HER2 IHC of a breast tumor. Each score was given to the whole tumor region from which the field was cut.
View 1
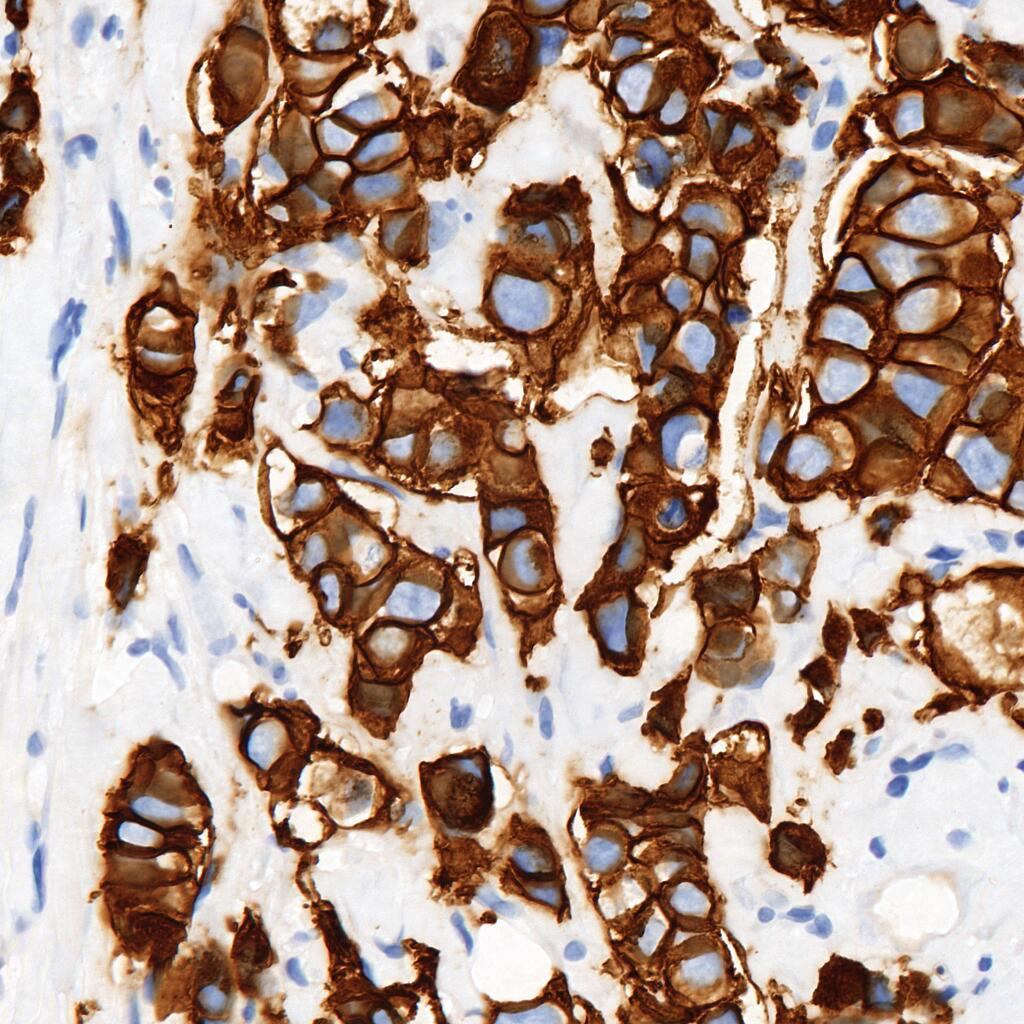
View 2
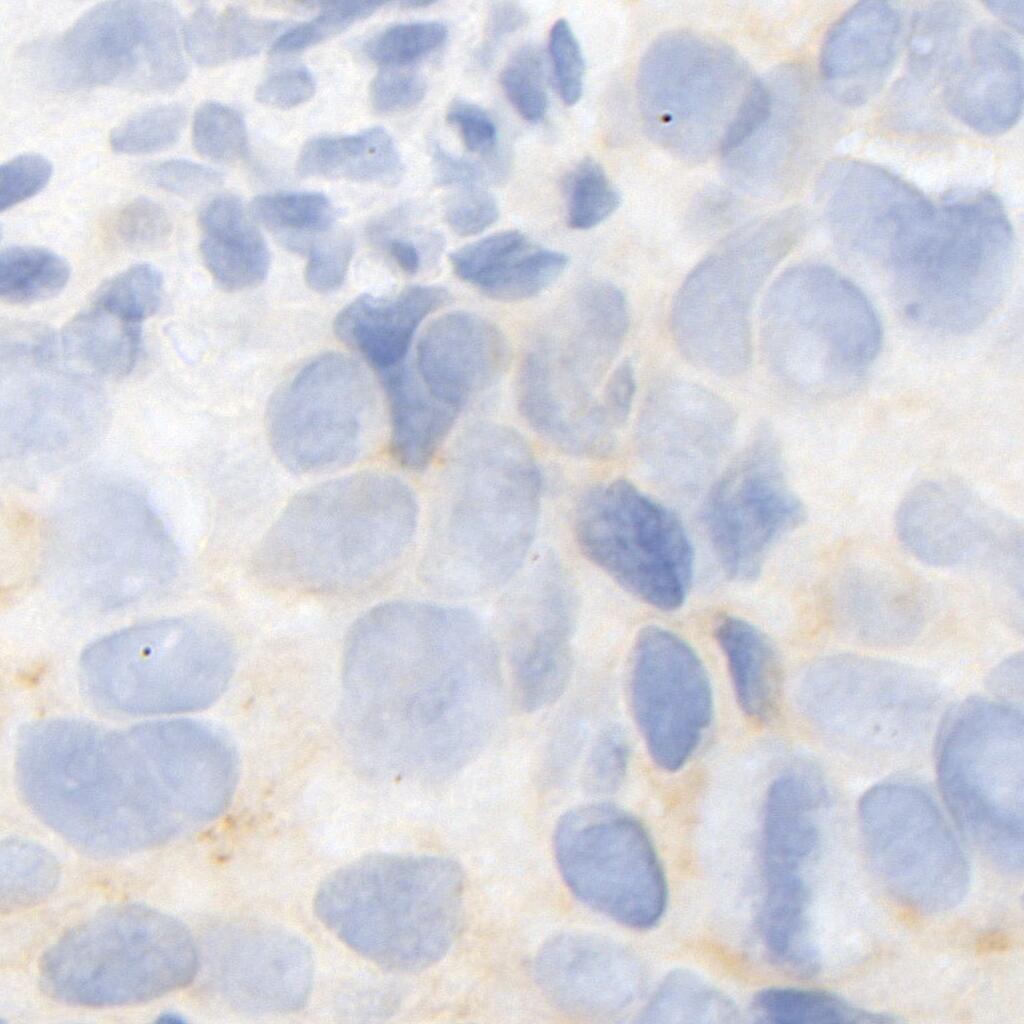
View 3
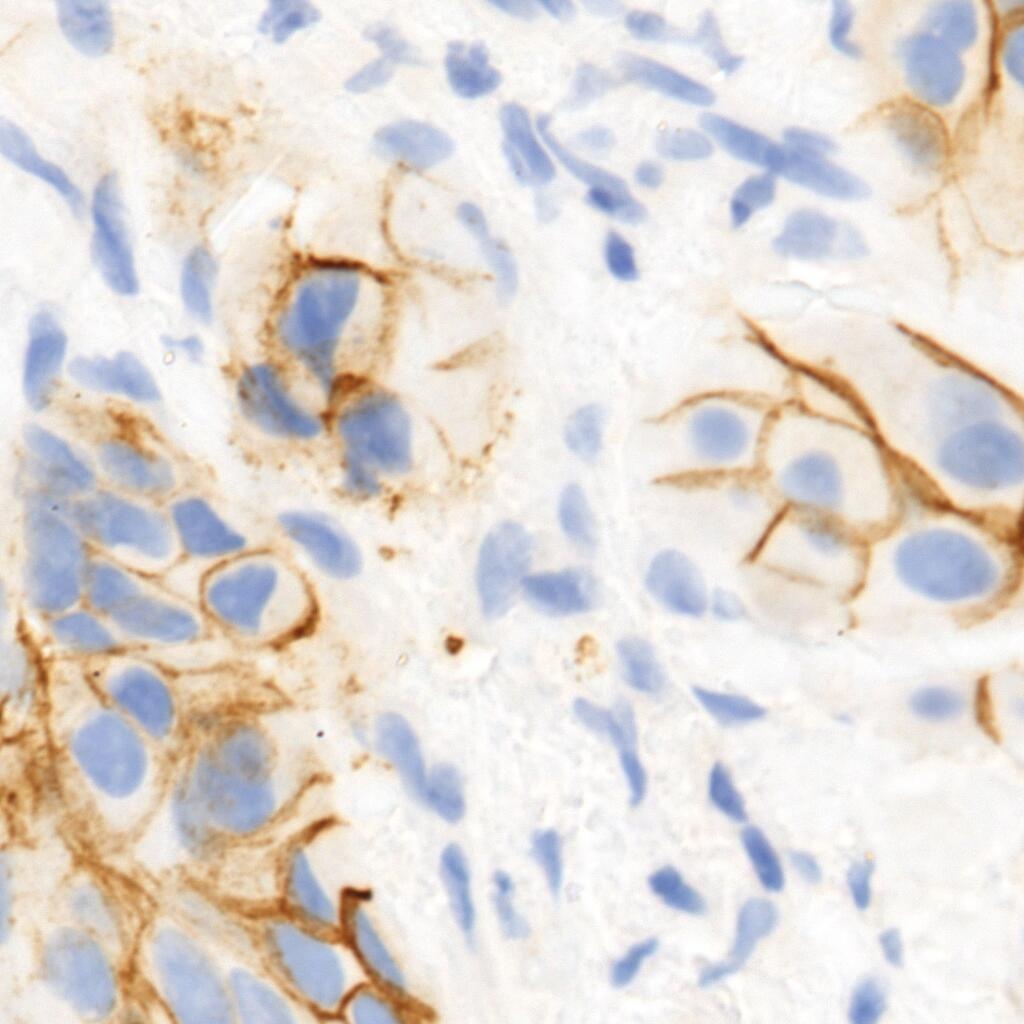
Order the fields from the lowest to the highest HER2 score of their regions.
View 2 (0), View 3 (2+), View 1 (3+).
View 1: positive.
View 2: negative.
View 3: equivocal.